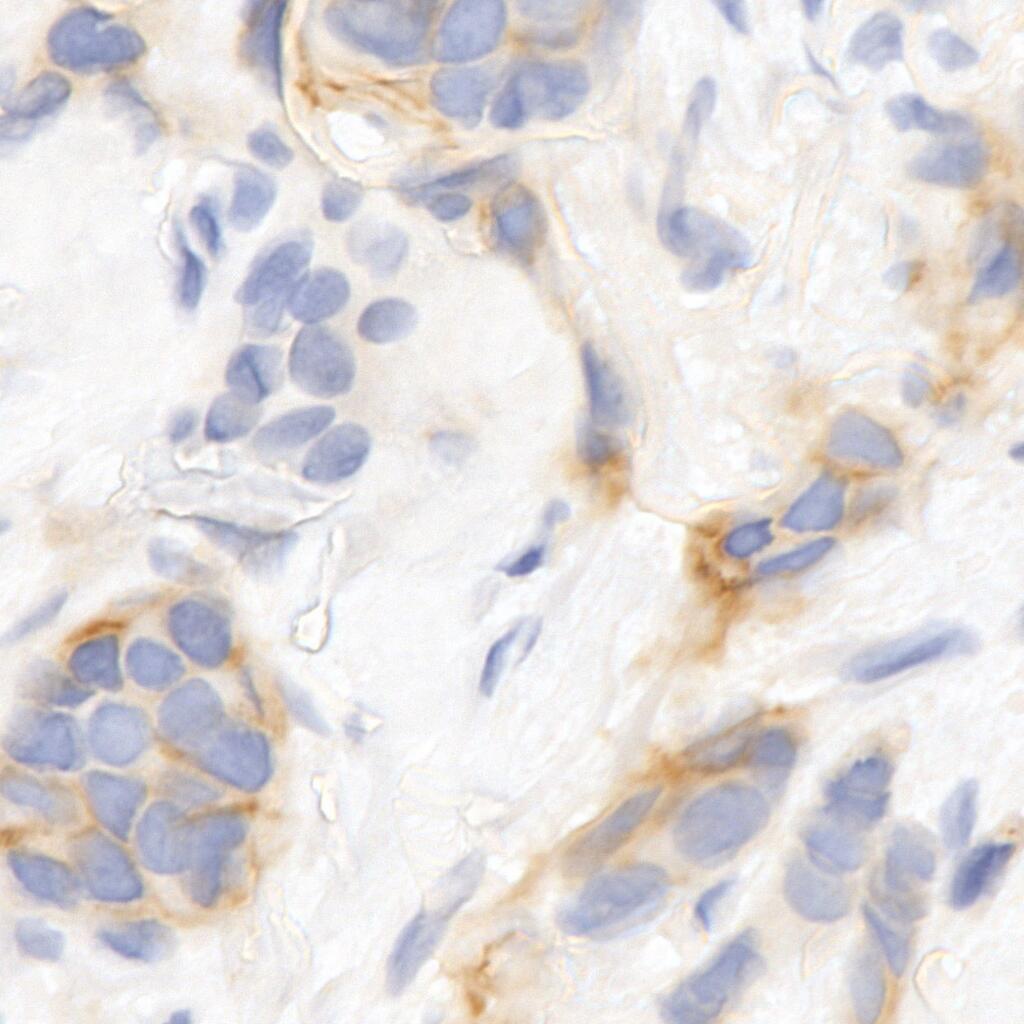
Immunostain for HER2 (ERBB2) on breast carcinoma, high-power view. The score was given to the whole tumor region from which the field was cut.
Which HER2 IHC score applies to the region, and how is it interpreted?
The region scores 1+, a score defined as faint or weak, incomplete membrane staining. The result is negative.